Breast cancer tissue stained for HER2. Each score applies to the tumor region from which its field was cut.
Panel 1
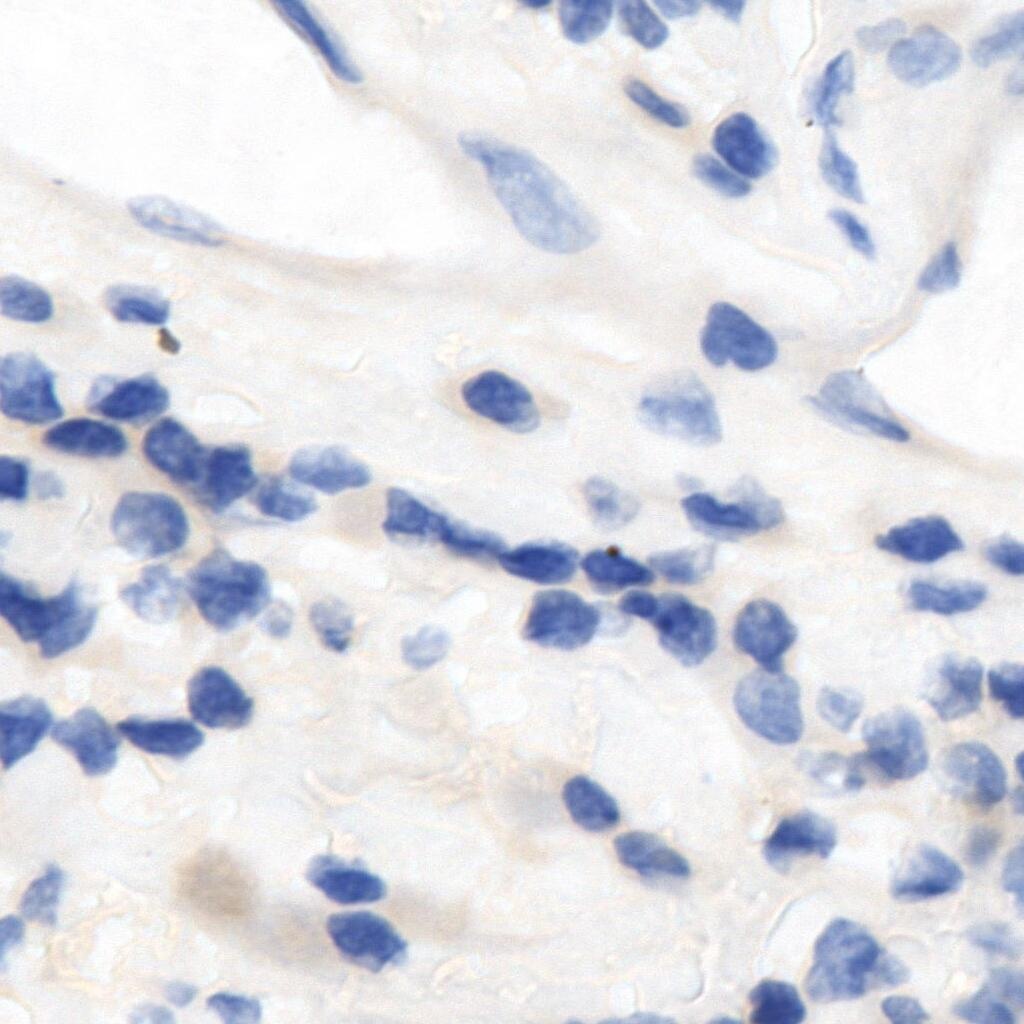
IHC score of the tumor region: 0
Interpretation: negative
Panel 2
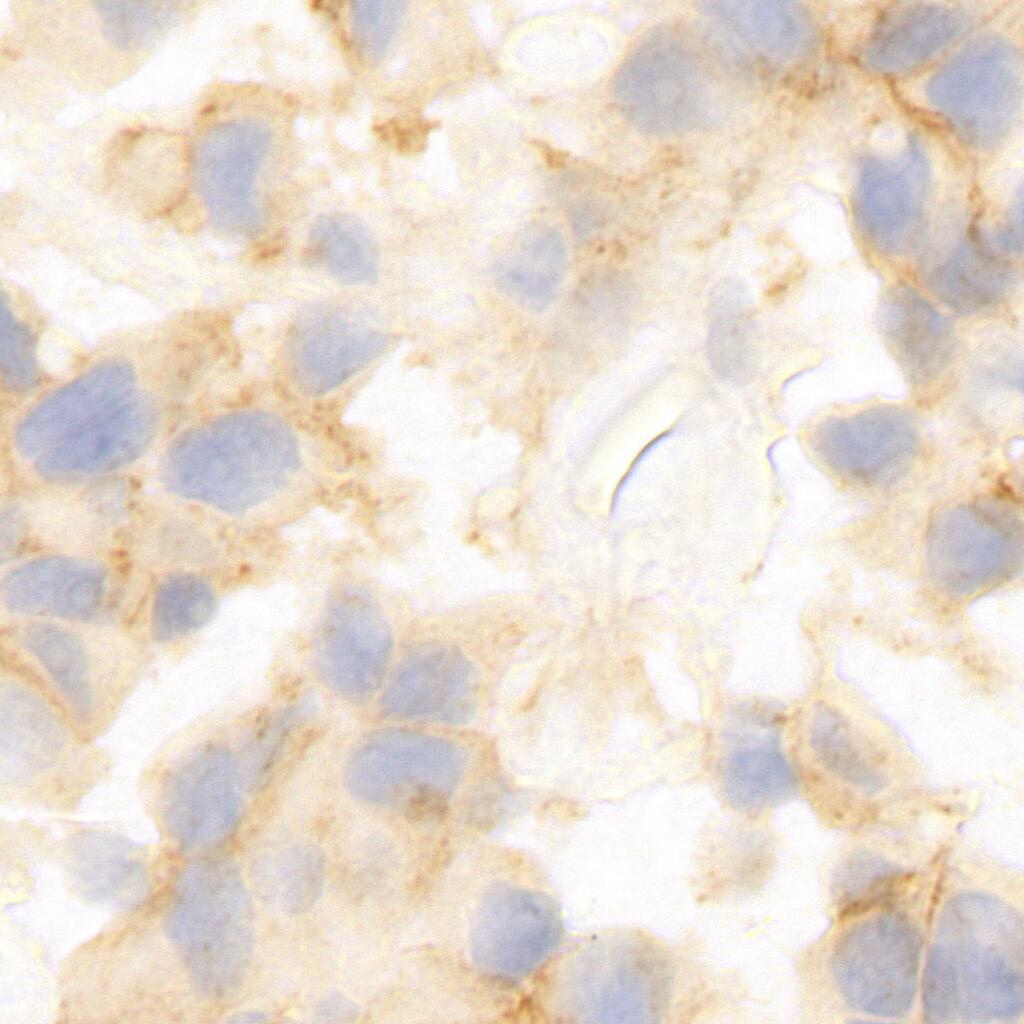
HER2 score of the region: 1+
Interpretation: negative